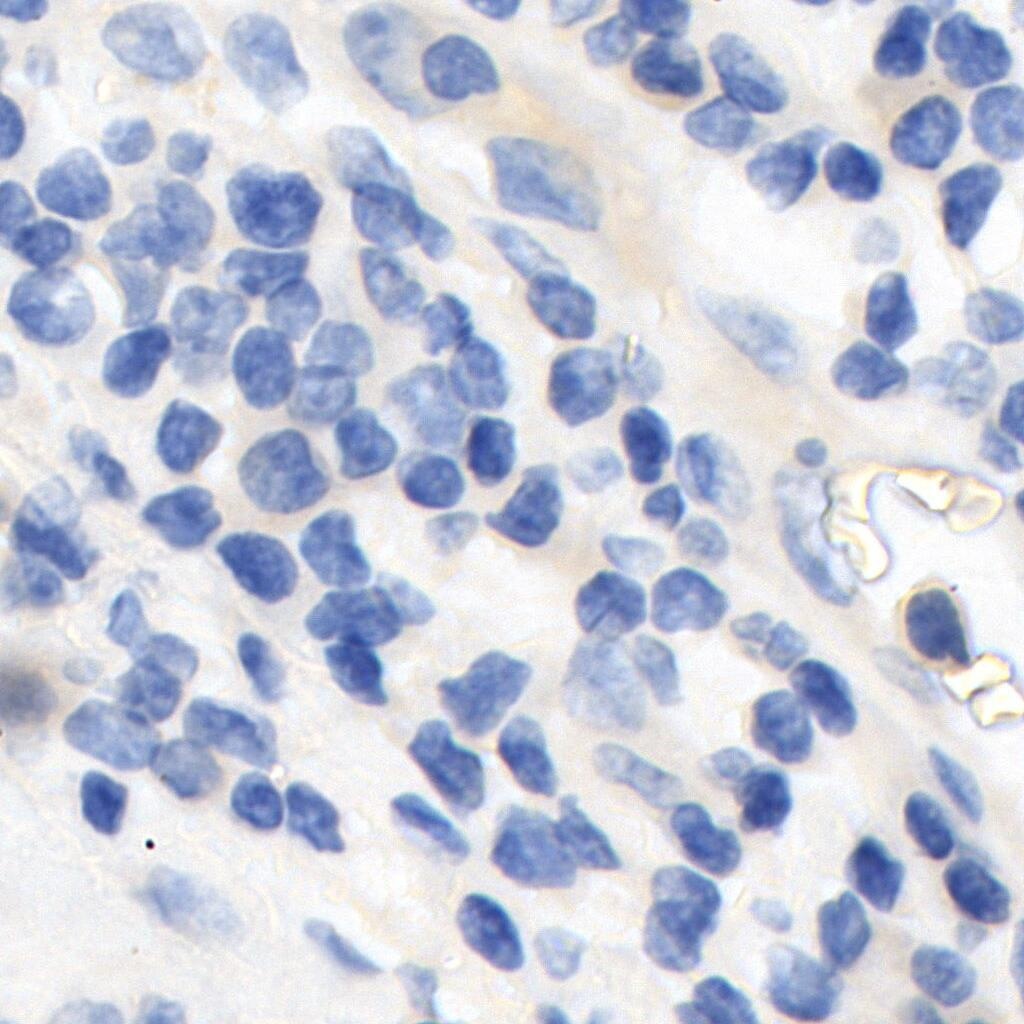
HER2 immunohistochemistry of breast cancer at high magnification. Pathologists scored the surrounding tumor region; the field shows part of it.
{"region_her2_score": "0", "interpretation": "negative"}